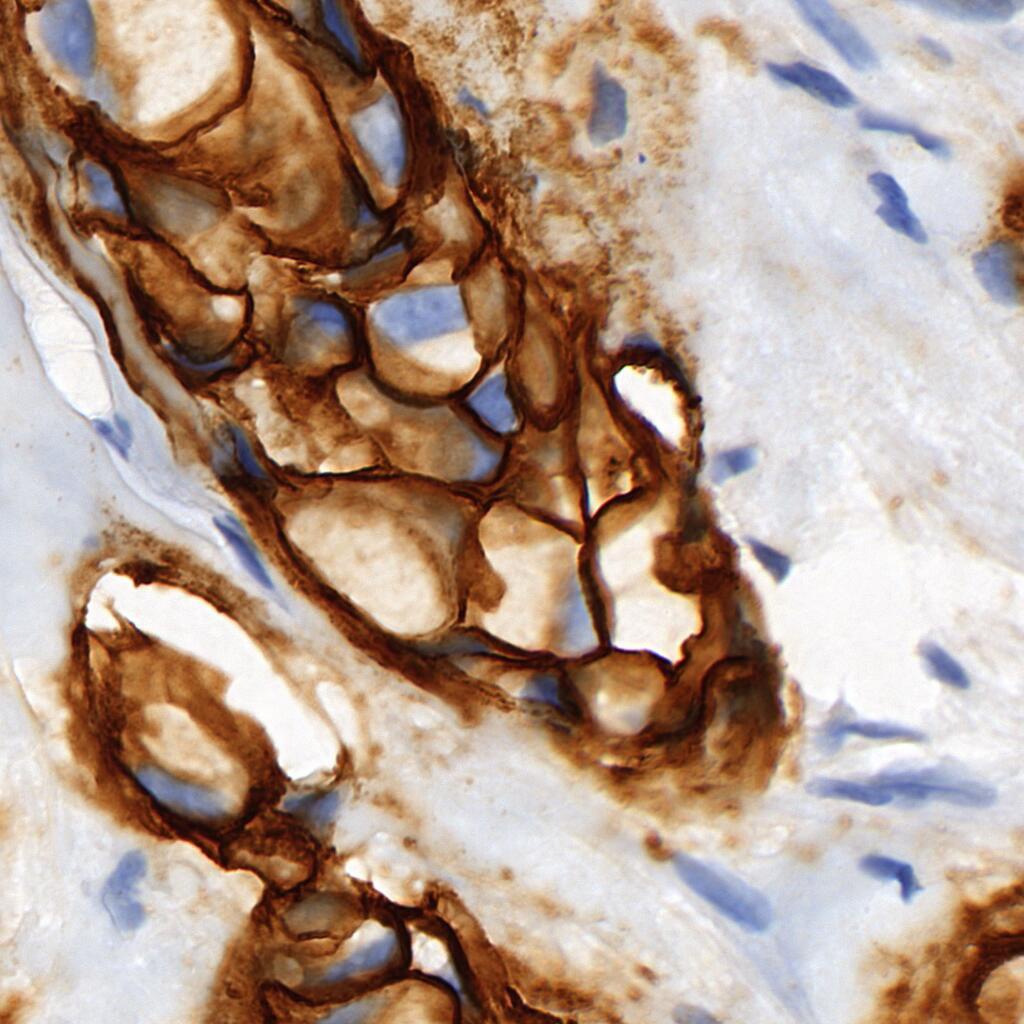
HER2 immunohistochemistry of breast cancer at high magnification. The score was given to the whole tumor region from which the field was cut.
Region's HER2 IHC score: 3+
Interpretation: positive